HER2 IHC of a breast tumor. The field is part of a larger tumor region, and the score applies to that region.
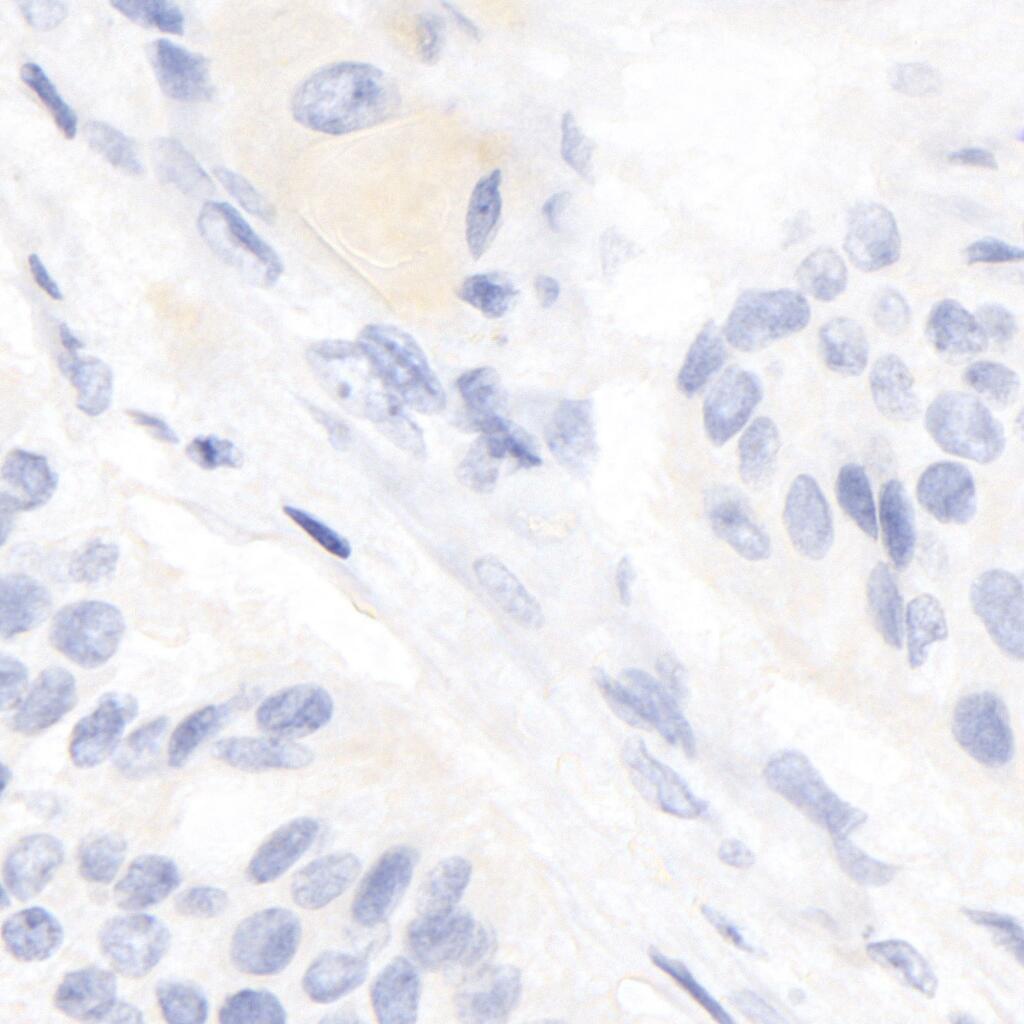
HER2 score of the region: 0 (negative).